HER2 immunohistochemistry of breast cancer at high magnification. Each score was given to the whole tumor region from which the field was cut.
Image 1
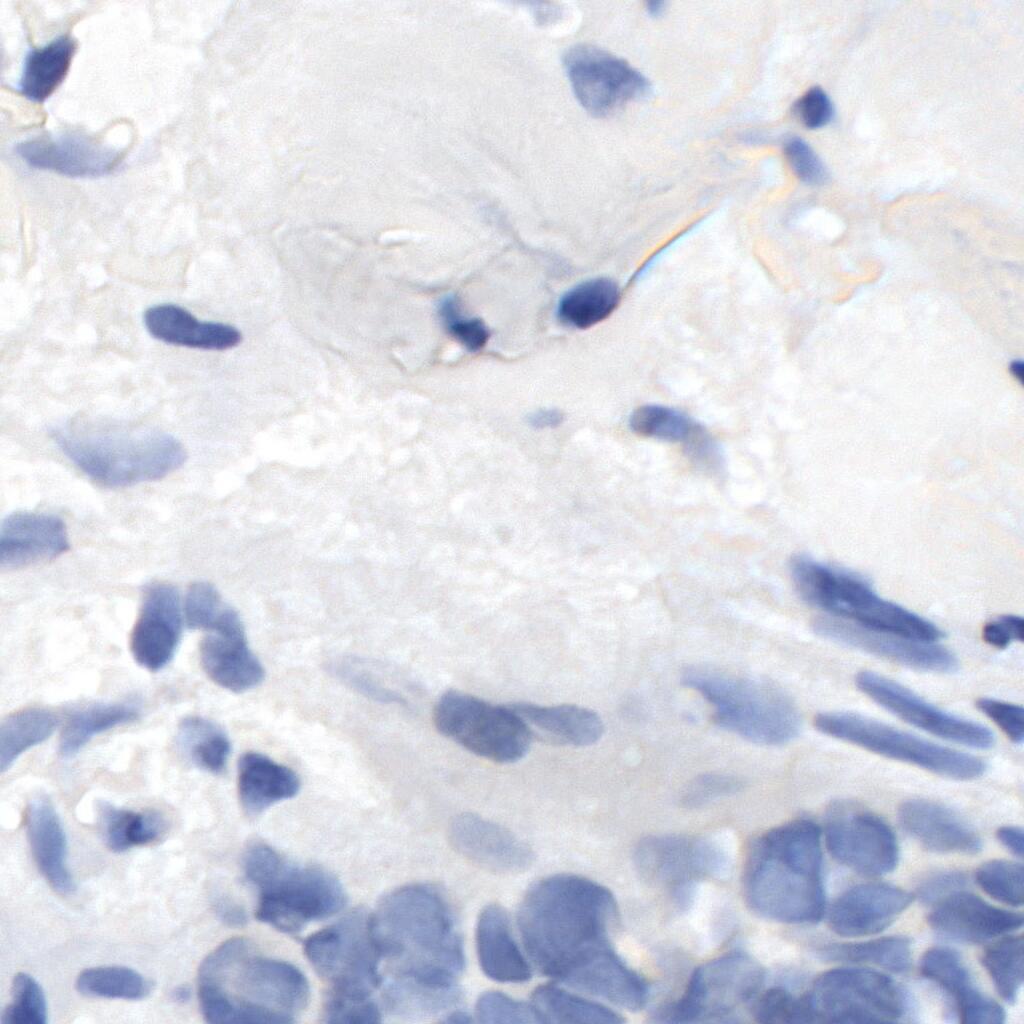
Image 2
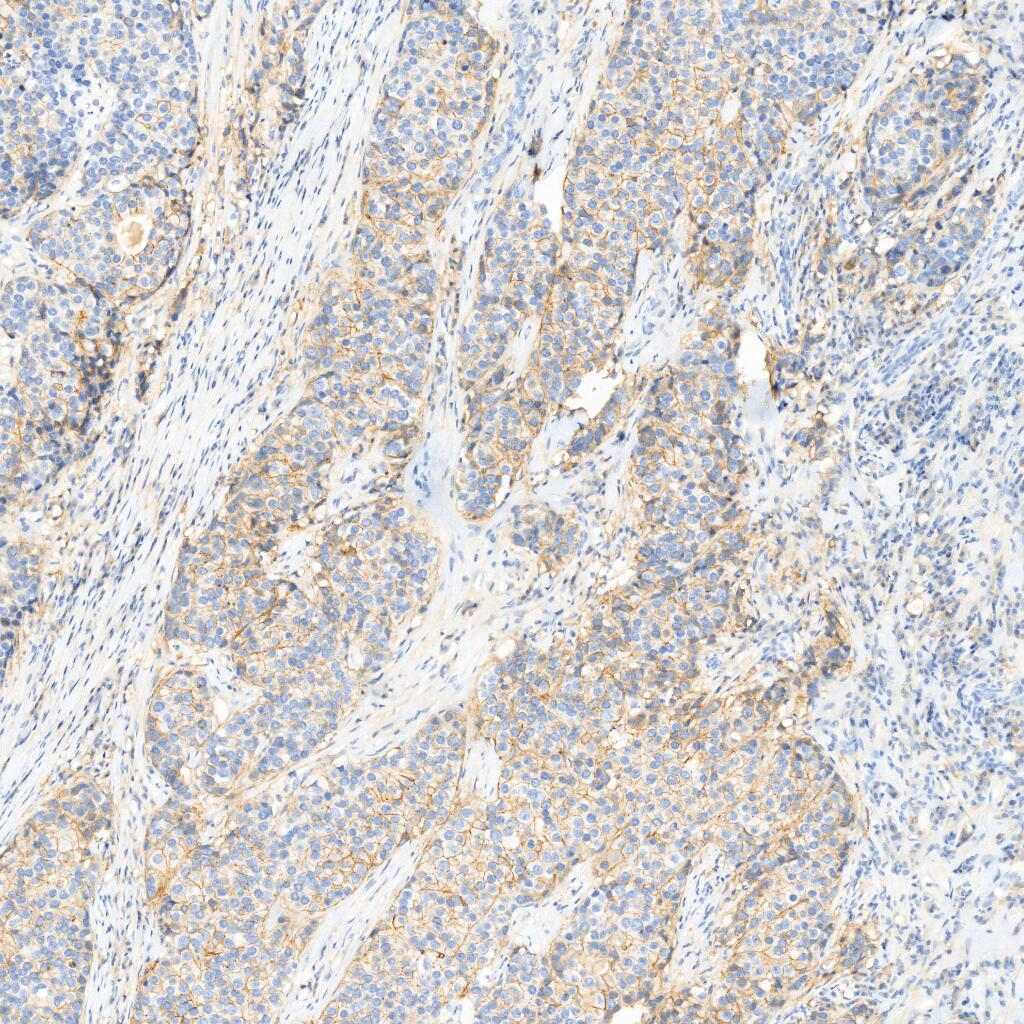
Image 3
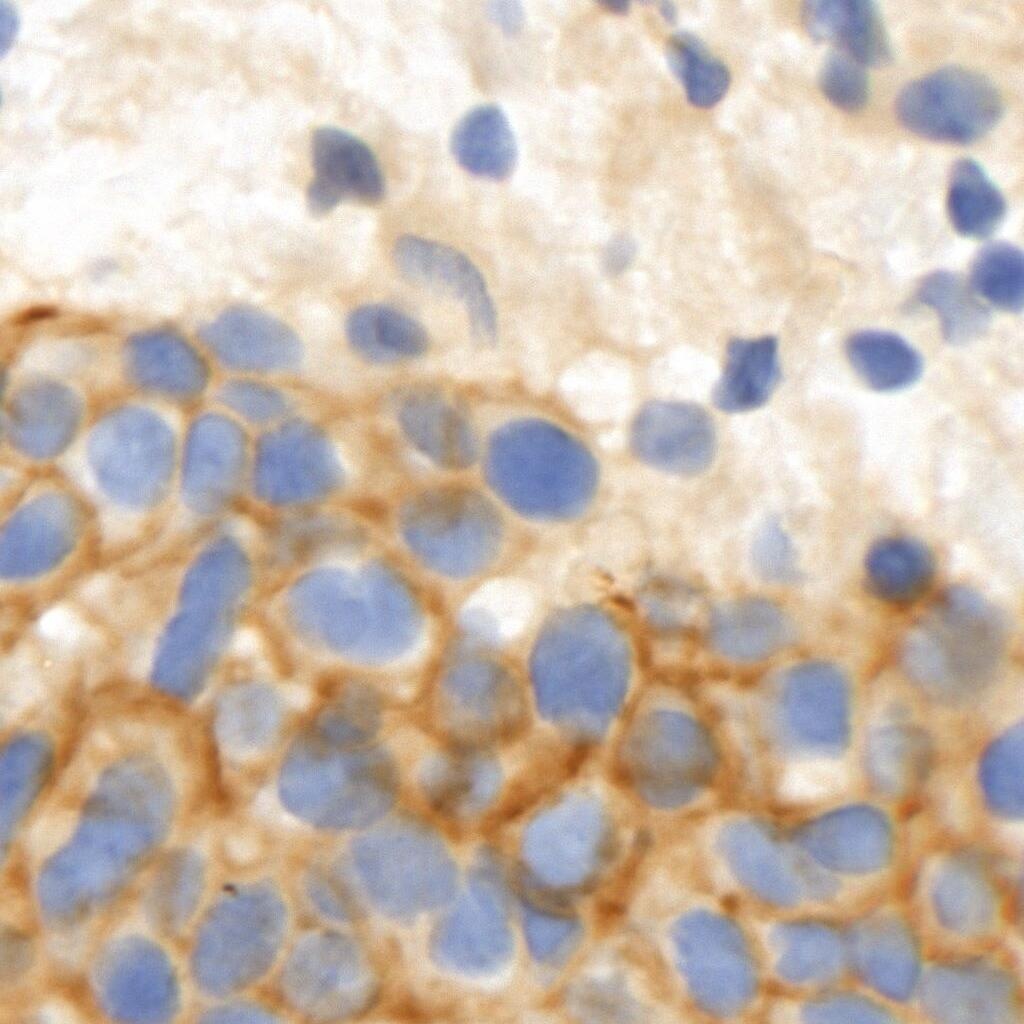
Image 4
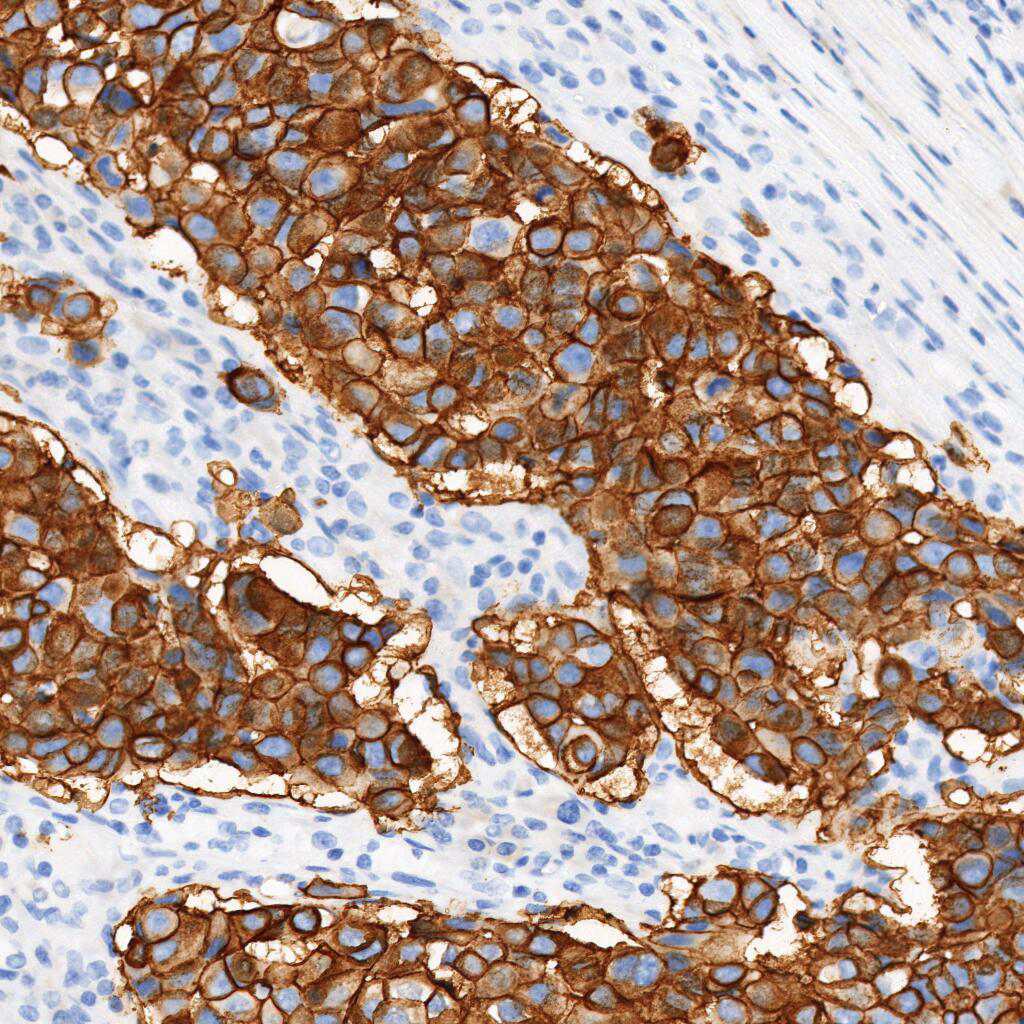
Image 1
{"region_her2_ihc_score": "0", "interpretation": "negative"}
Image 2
{"region_her2_score": "2+", "interpretation": "equivocal"}
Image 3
{"region_her2_score": "2+", "interpretation": "equivocal"}
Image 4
{"region_her2_ihc_score": "3+", "interpretation": "positive"}